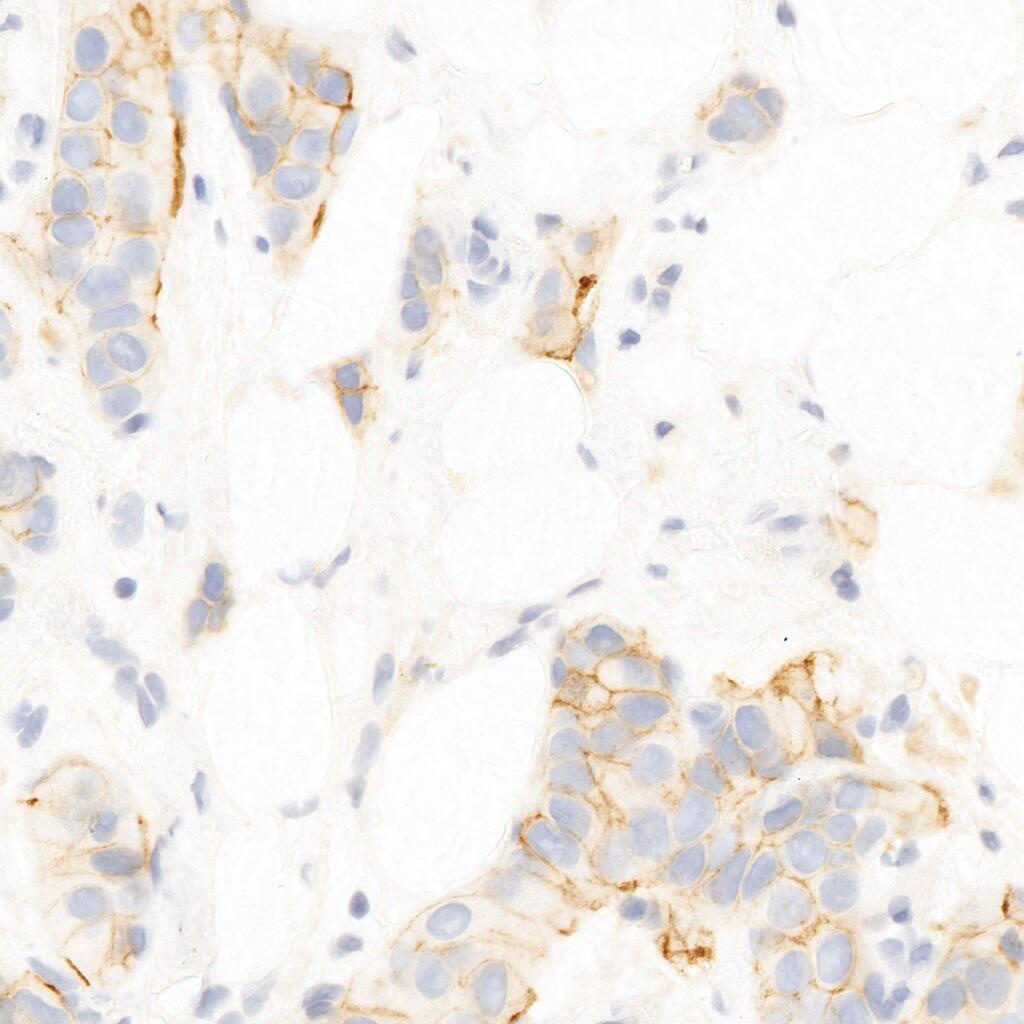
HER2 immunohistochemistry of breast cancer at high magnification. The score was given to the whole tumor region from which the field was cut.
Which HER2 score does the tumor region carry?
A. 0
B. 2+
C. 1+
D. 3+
C. 1+